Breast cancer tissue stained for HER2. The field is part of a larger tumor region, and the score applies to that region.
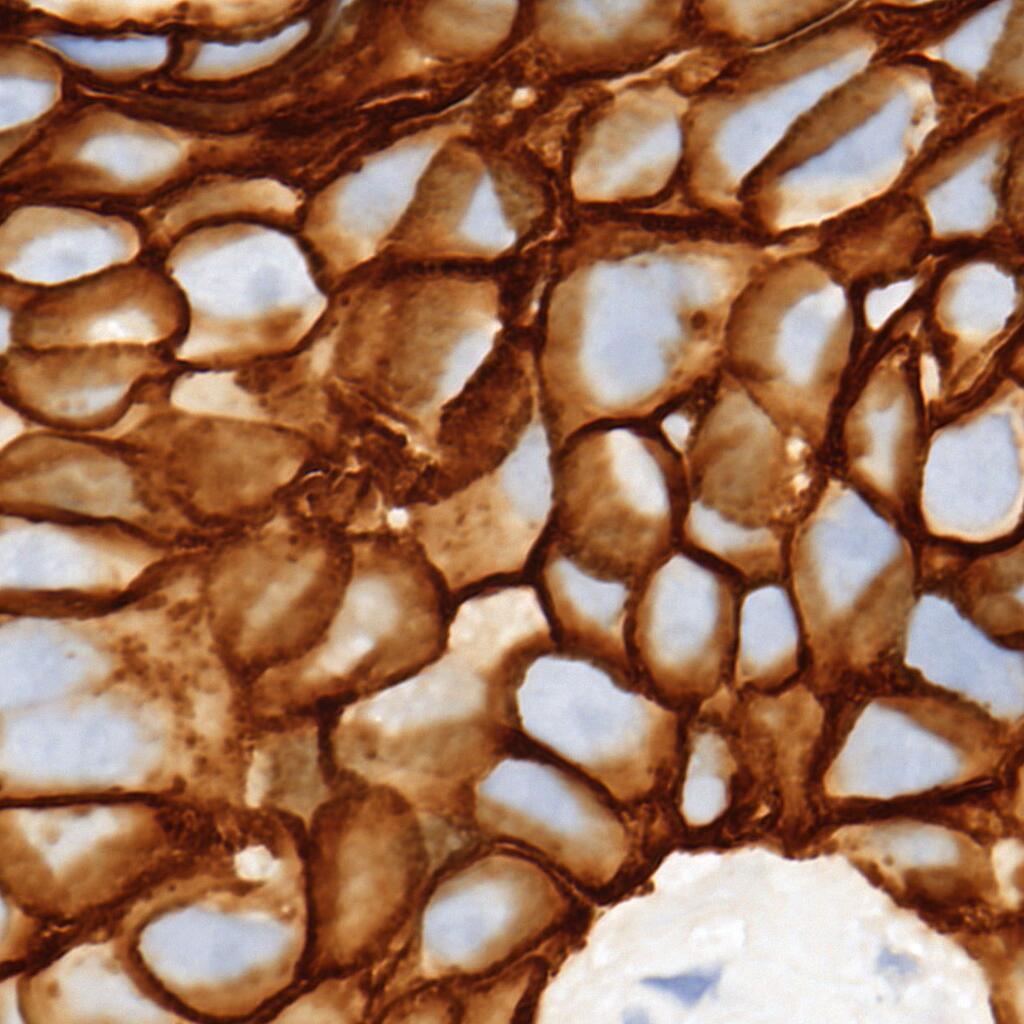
Region's HER2 IHC score: 3+
Interpretation: positive